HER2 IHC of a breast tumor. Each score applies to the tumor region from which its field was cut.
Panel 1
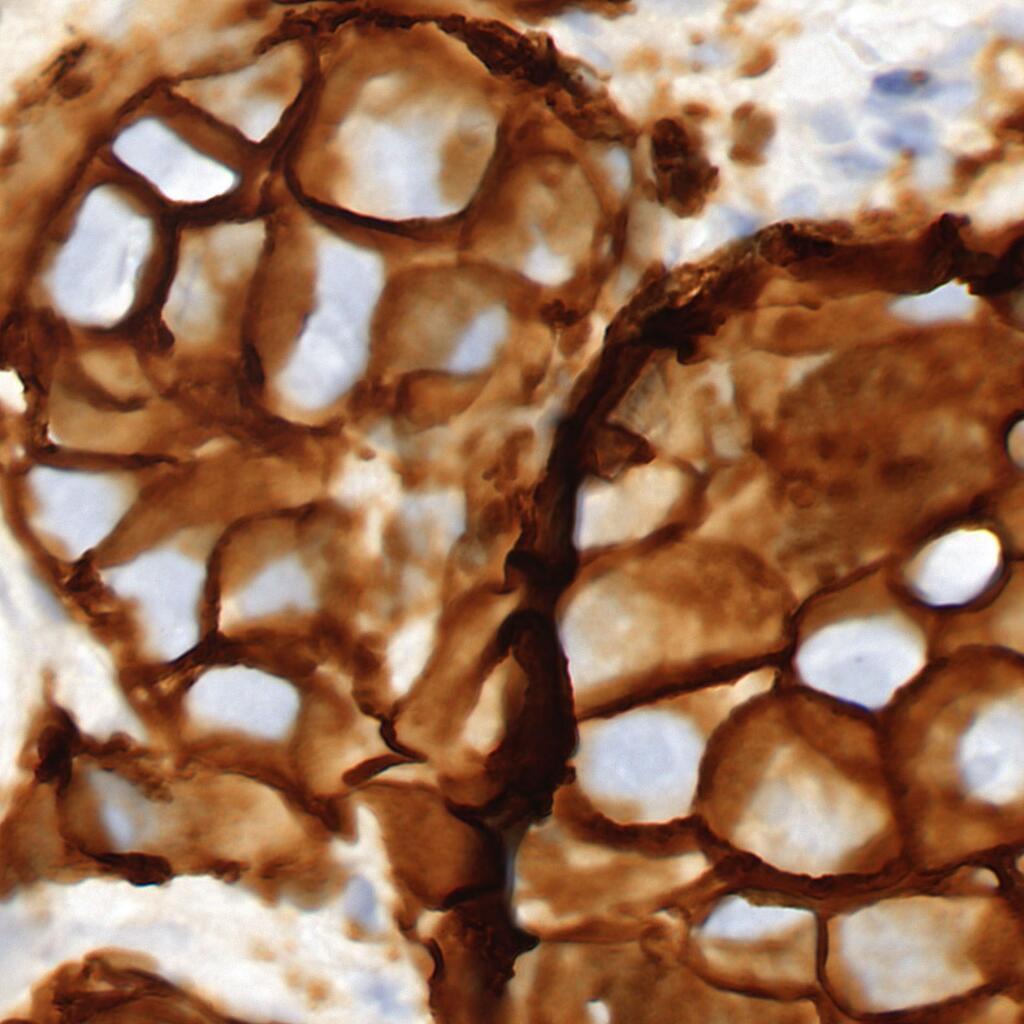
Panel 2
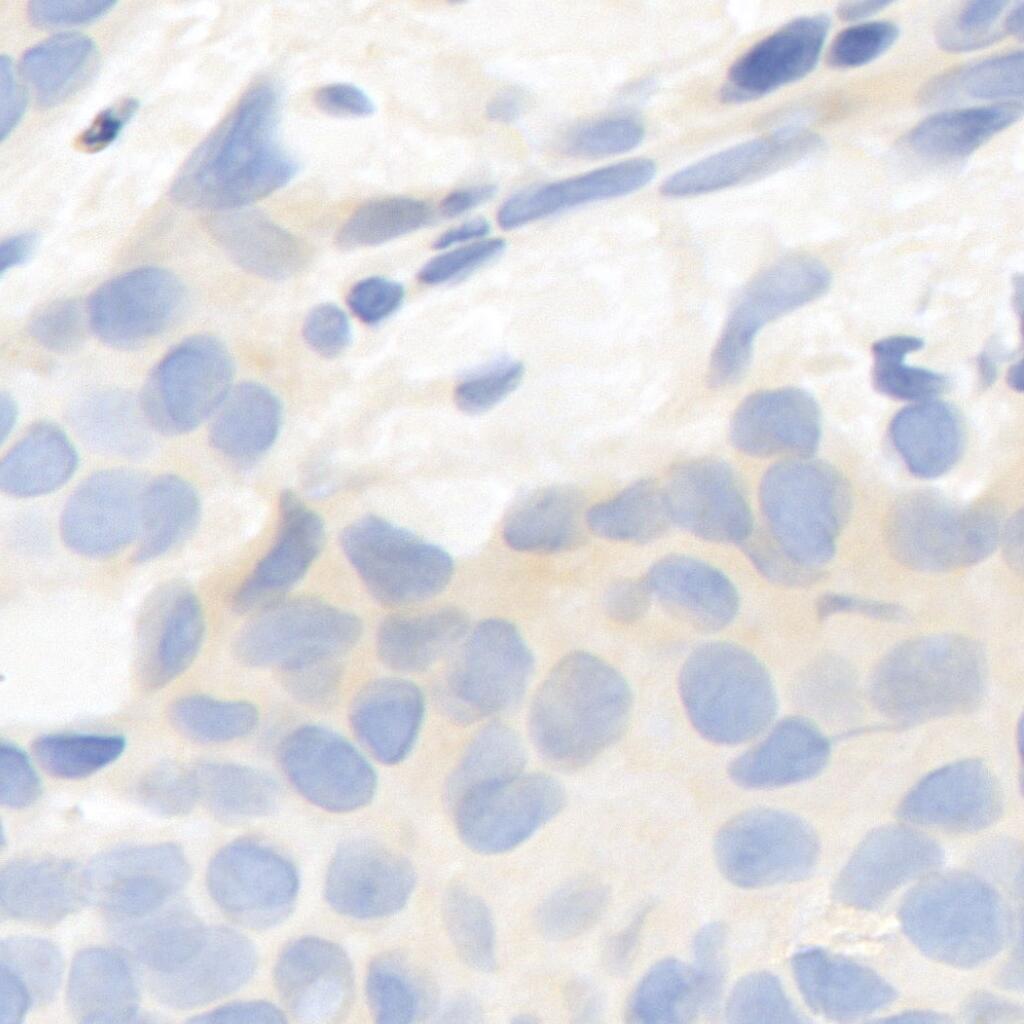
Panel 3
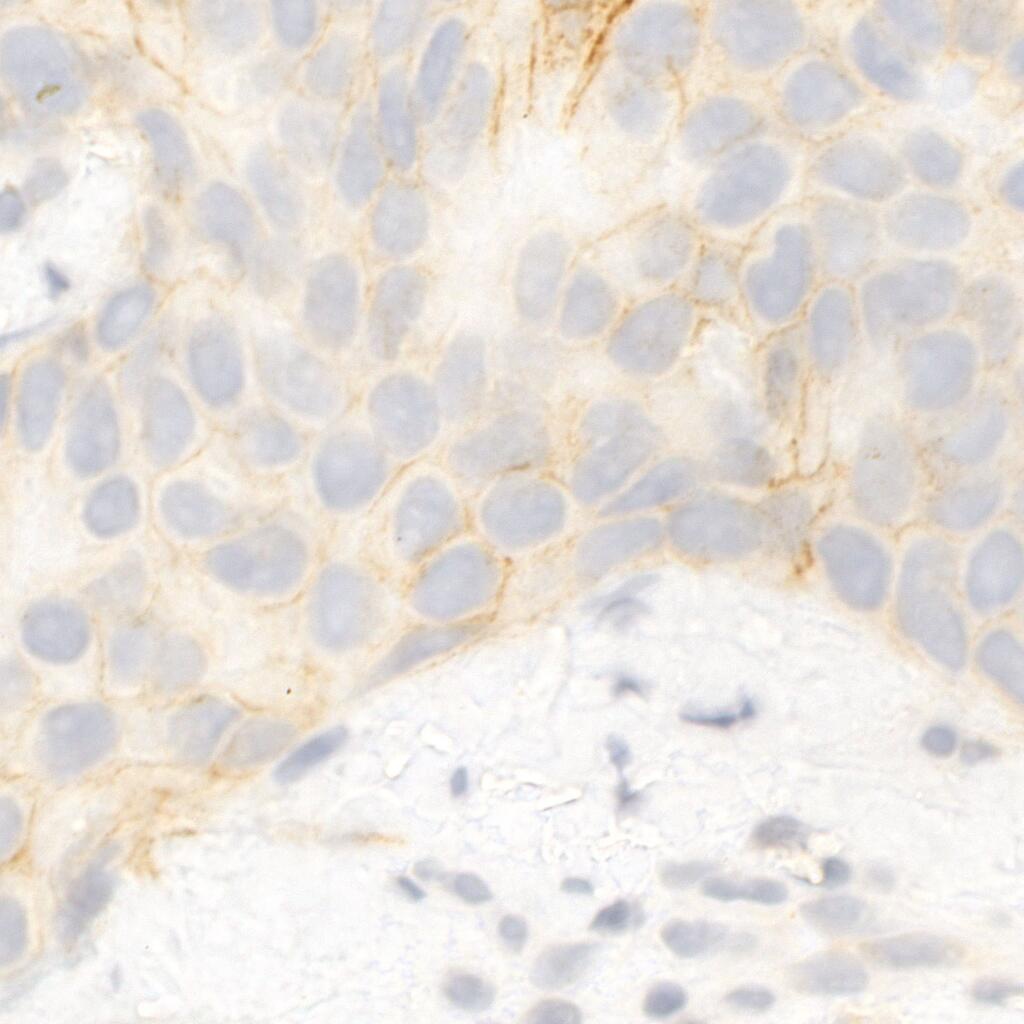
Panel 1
{"region_her2_score": "3+", "interpretation": "positive"}
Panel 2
{"region_her2_score": "0", "interpretation": "negative"}
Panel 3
{"region_her2_ihc_score": "1+", "interpretation": "negative"}